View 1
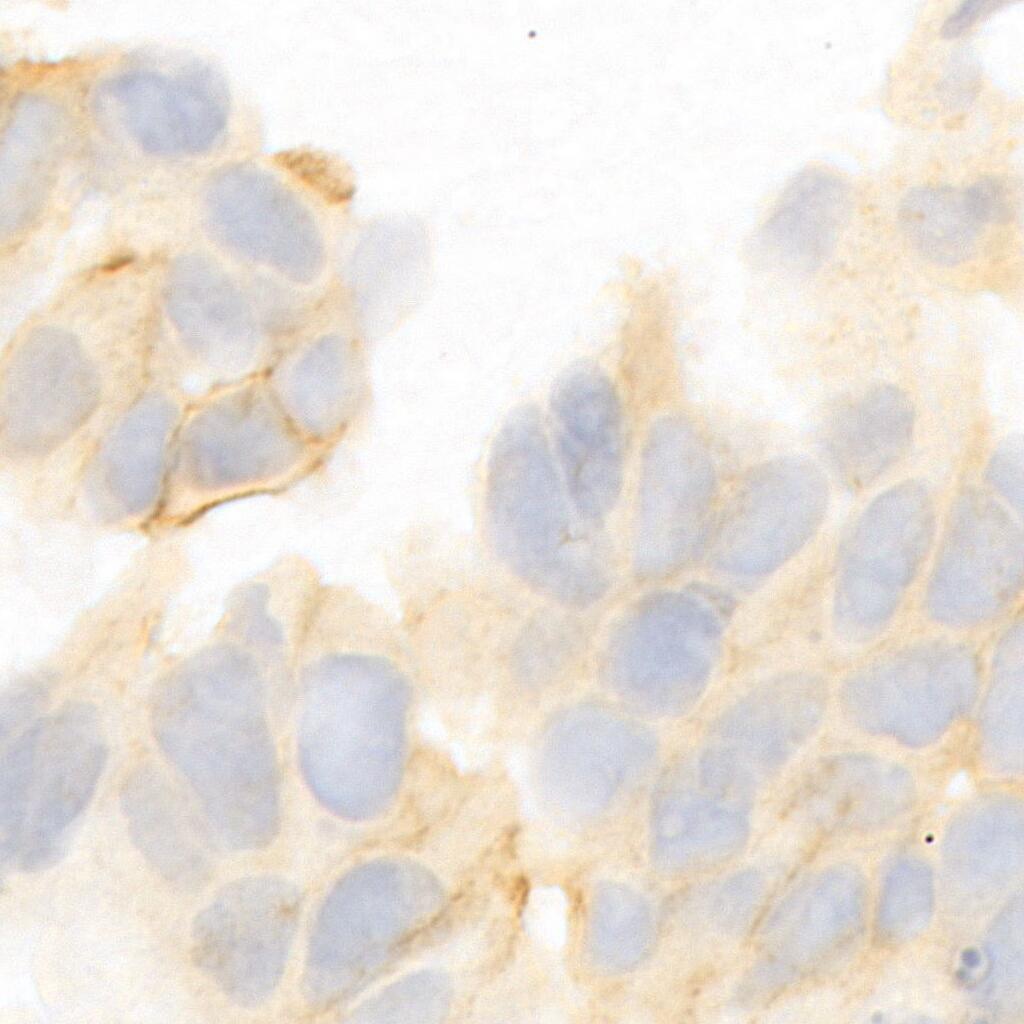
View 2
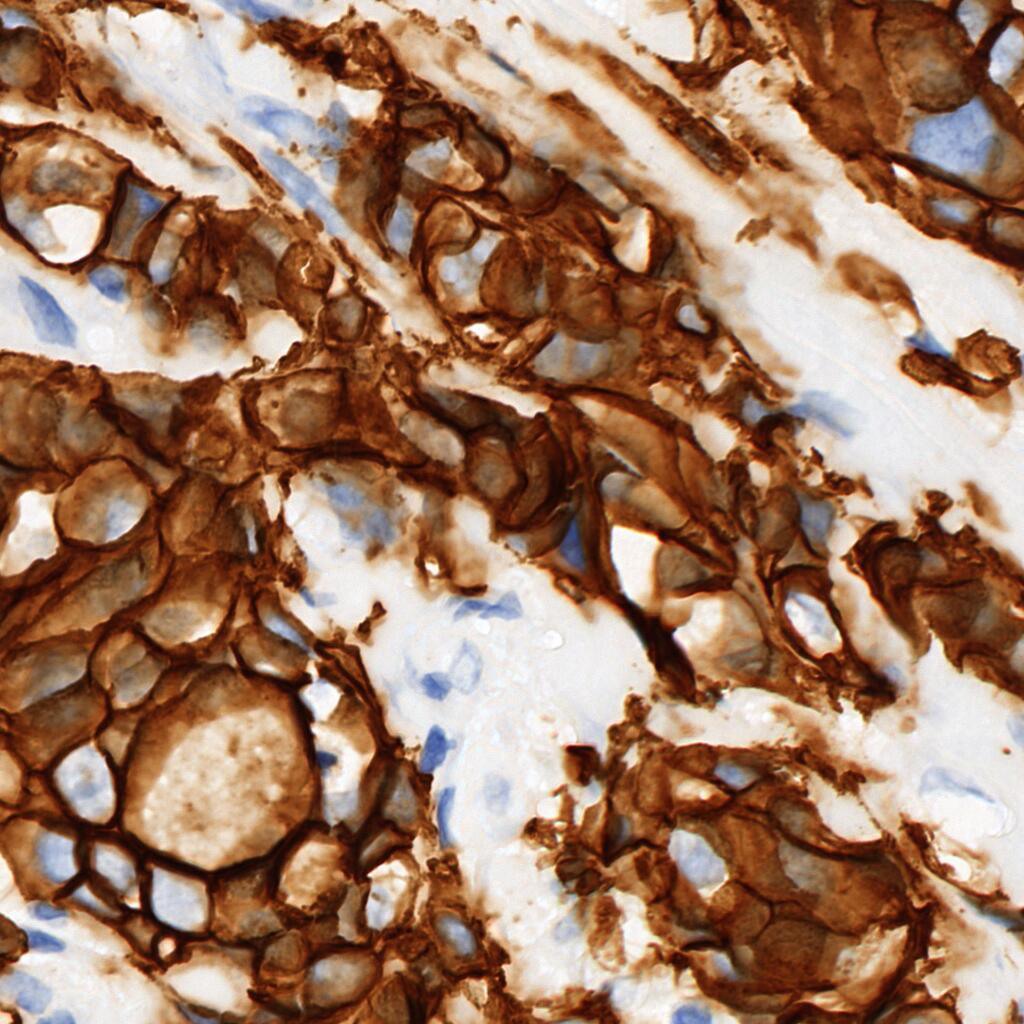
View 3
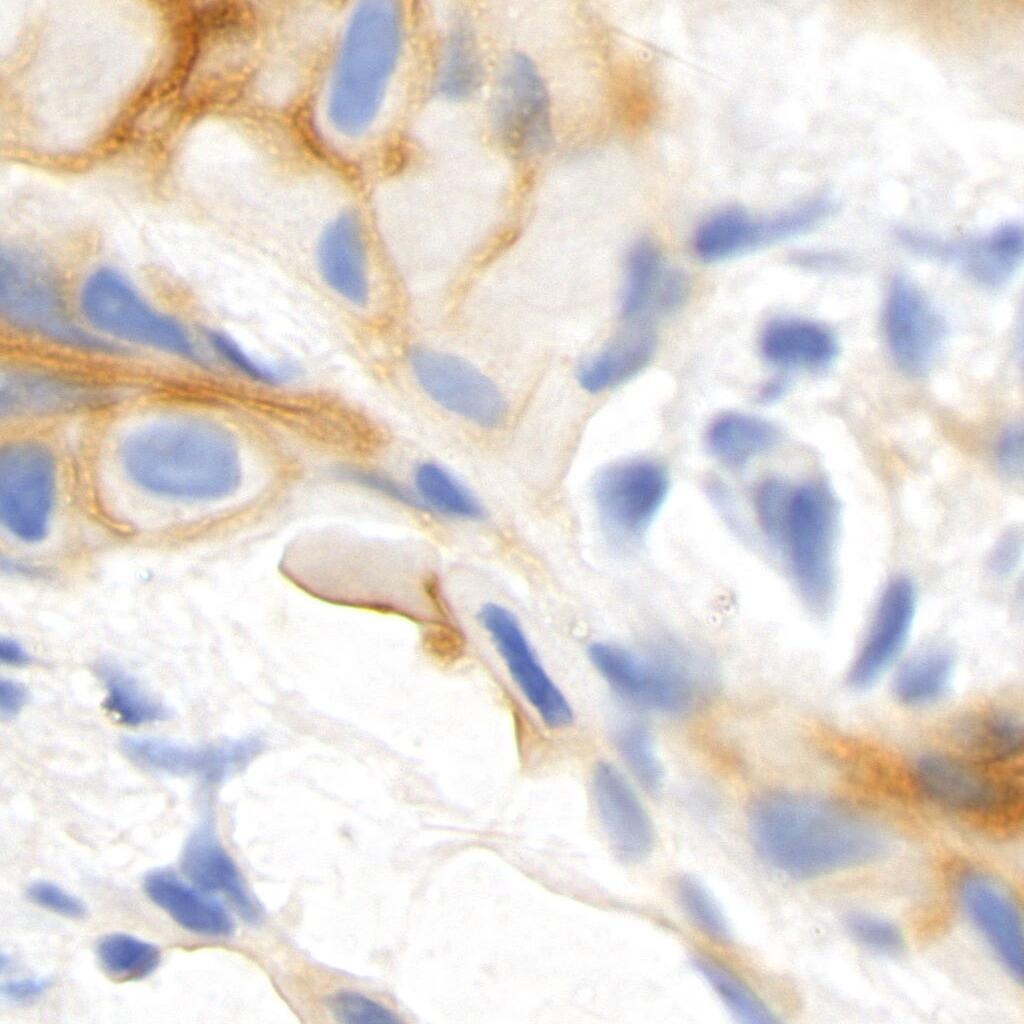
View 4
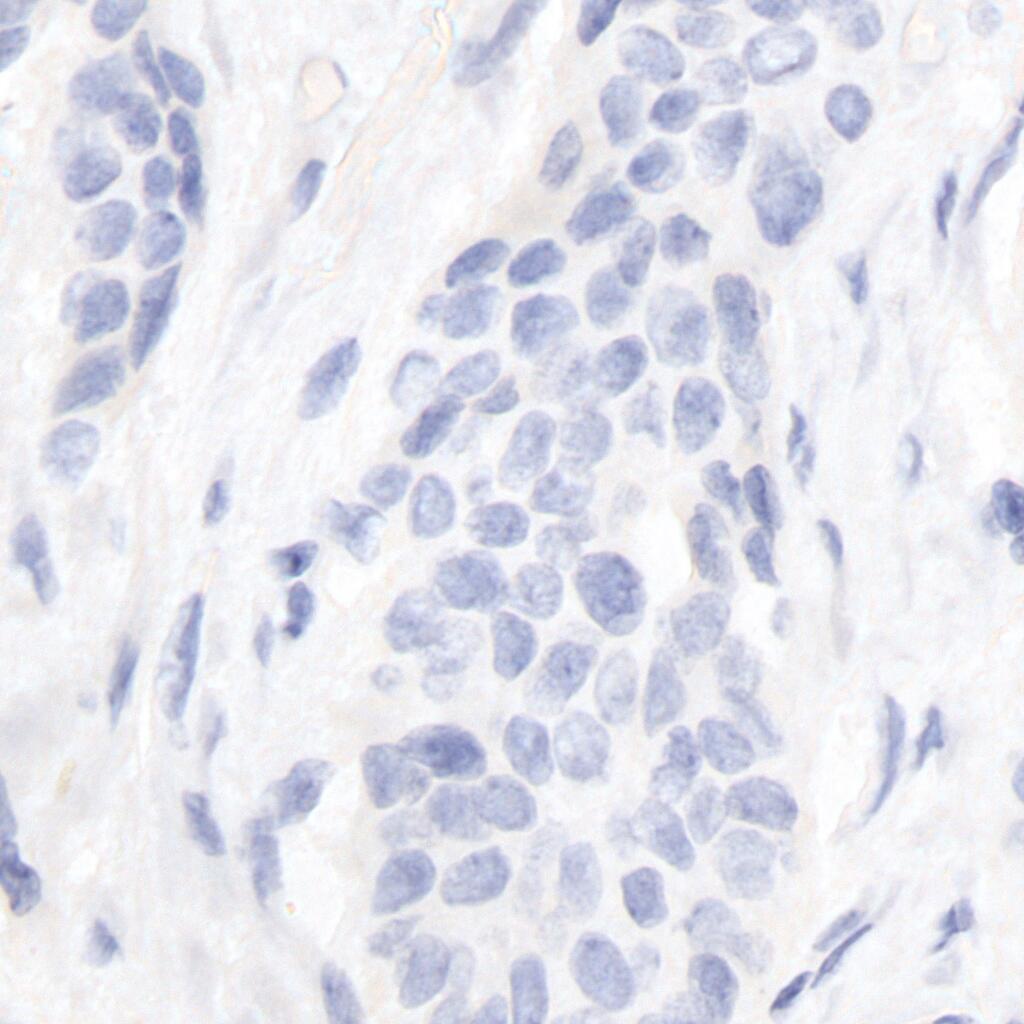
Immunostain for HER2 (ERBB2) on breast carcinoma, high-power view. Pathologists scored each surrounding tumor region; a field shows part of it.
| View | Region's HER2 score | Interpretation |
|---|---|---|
| 1 | 1+ | negative |
| 2 | 3+ | positive |
| 3 | 2+ | equivocal |
| 4 | 0 | negative |